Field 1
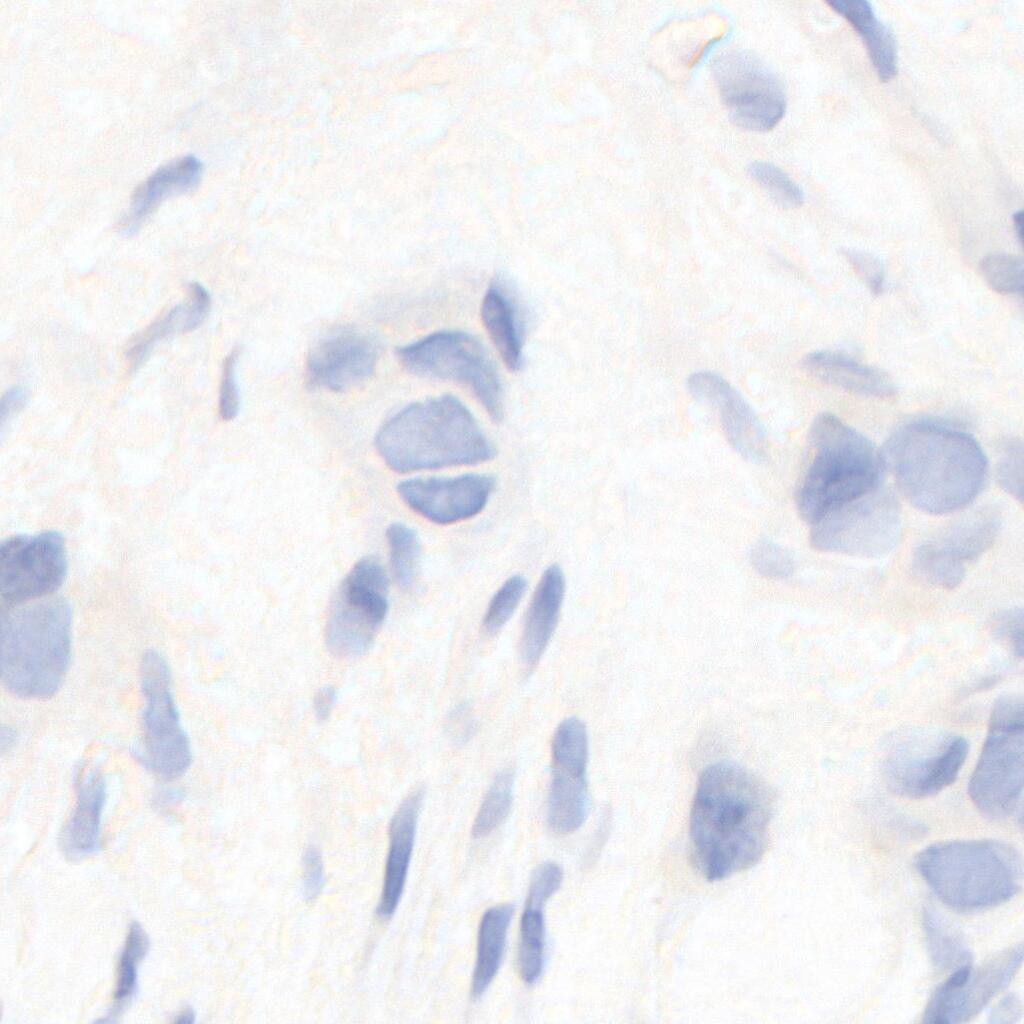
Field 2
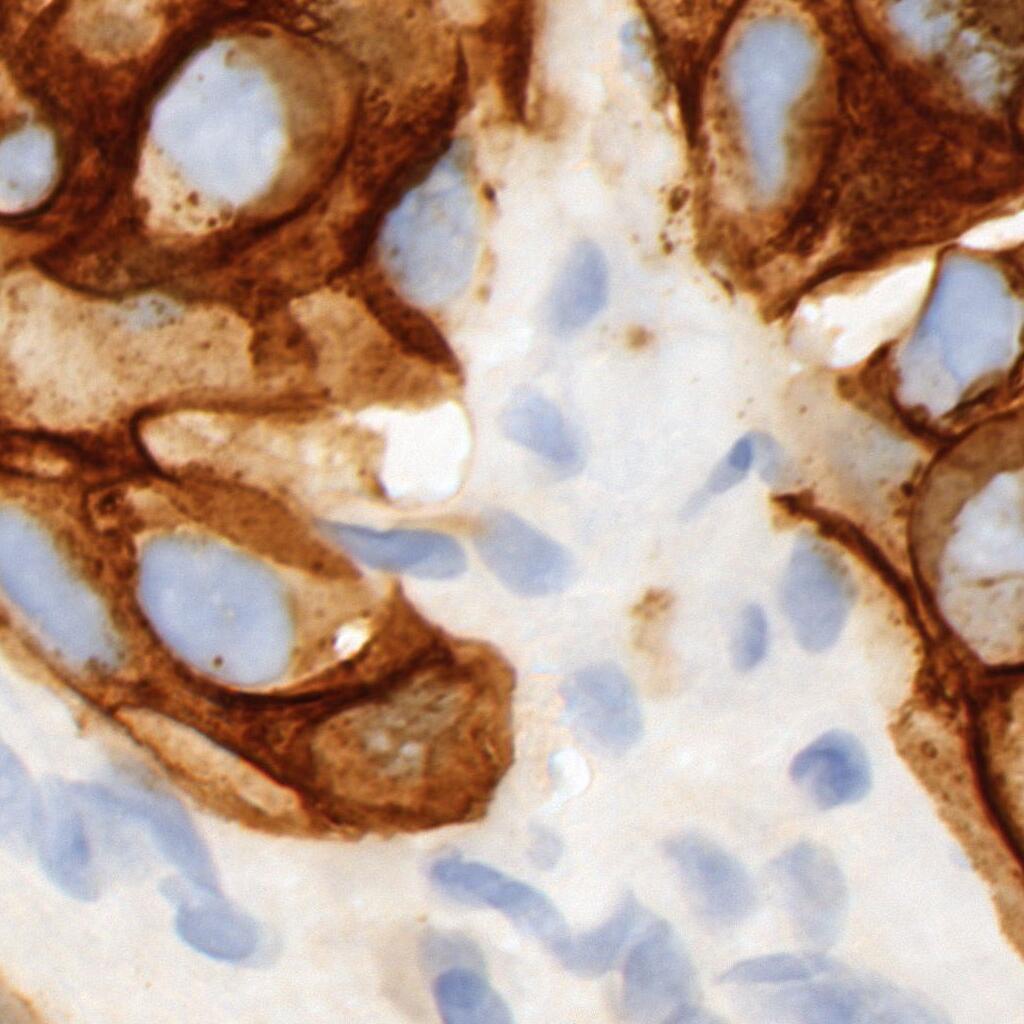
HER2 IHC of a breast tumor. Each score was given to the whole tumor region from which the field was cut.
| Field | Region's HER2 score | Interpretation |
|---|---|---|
| 1 | 0 | negative |
| 2 | 3+ | positive |